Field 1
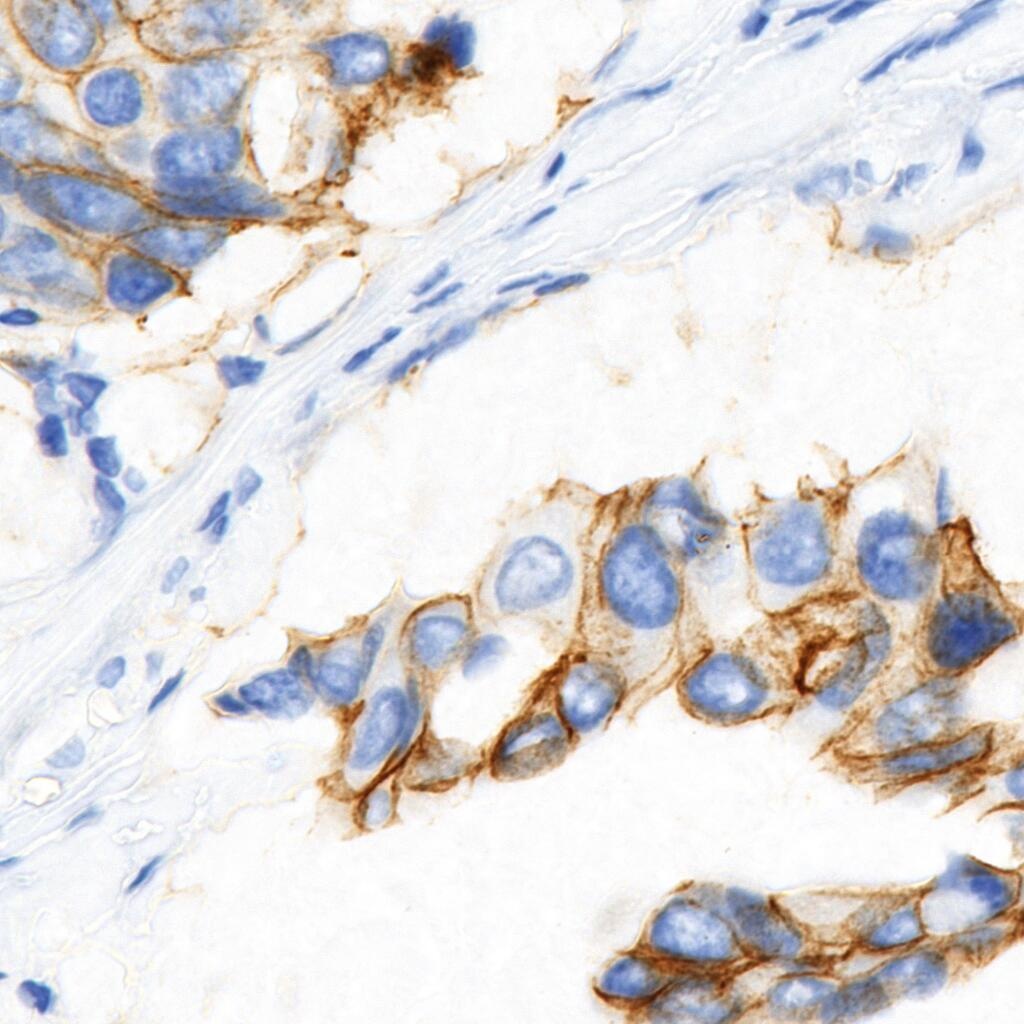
Breast cancer tissue stained for HER2.
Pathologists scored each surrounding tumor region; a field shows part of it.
The region scores 2+, which is equivocal.
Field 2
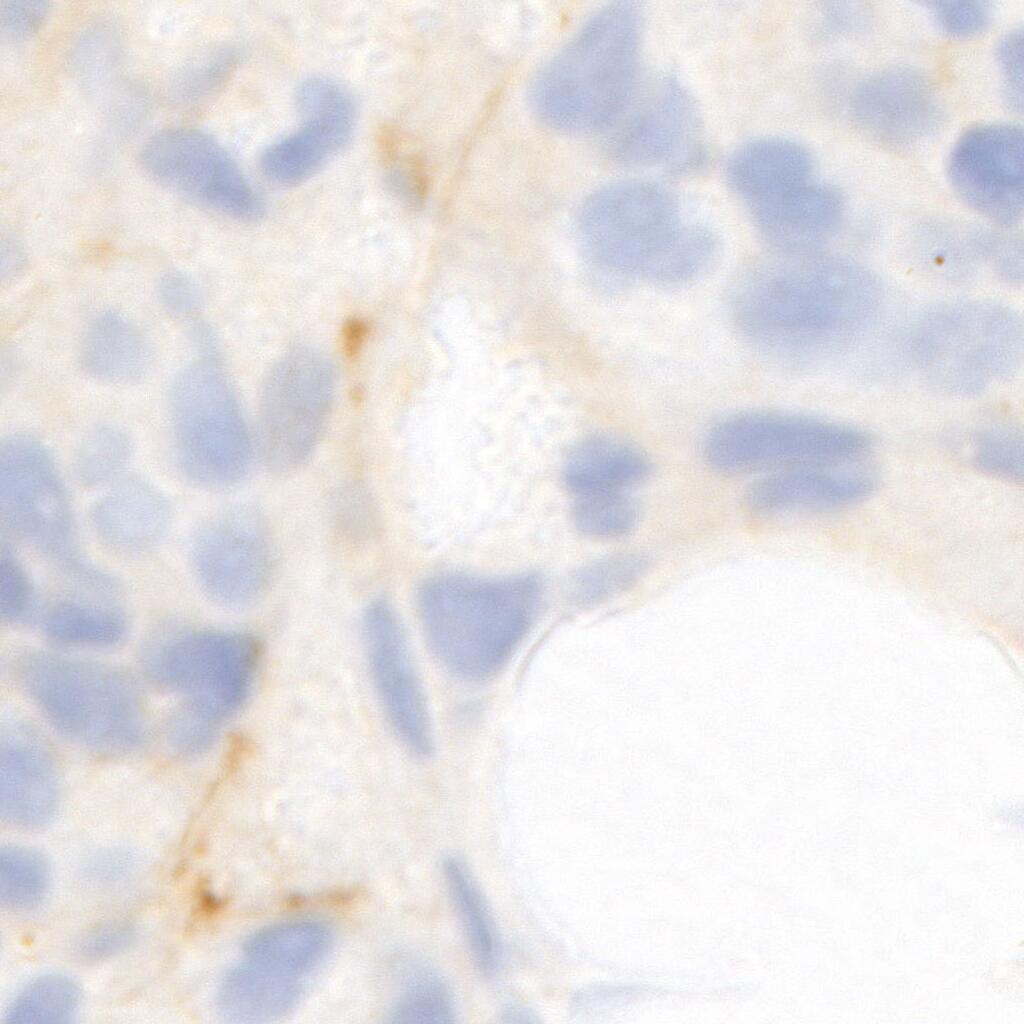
IHC score of the tumor region: 1+, negative.